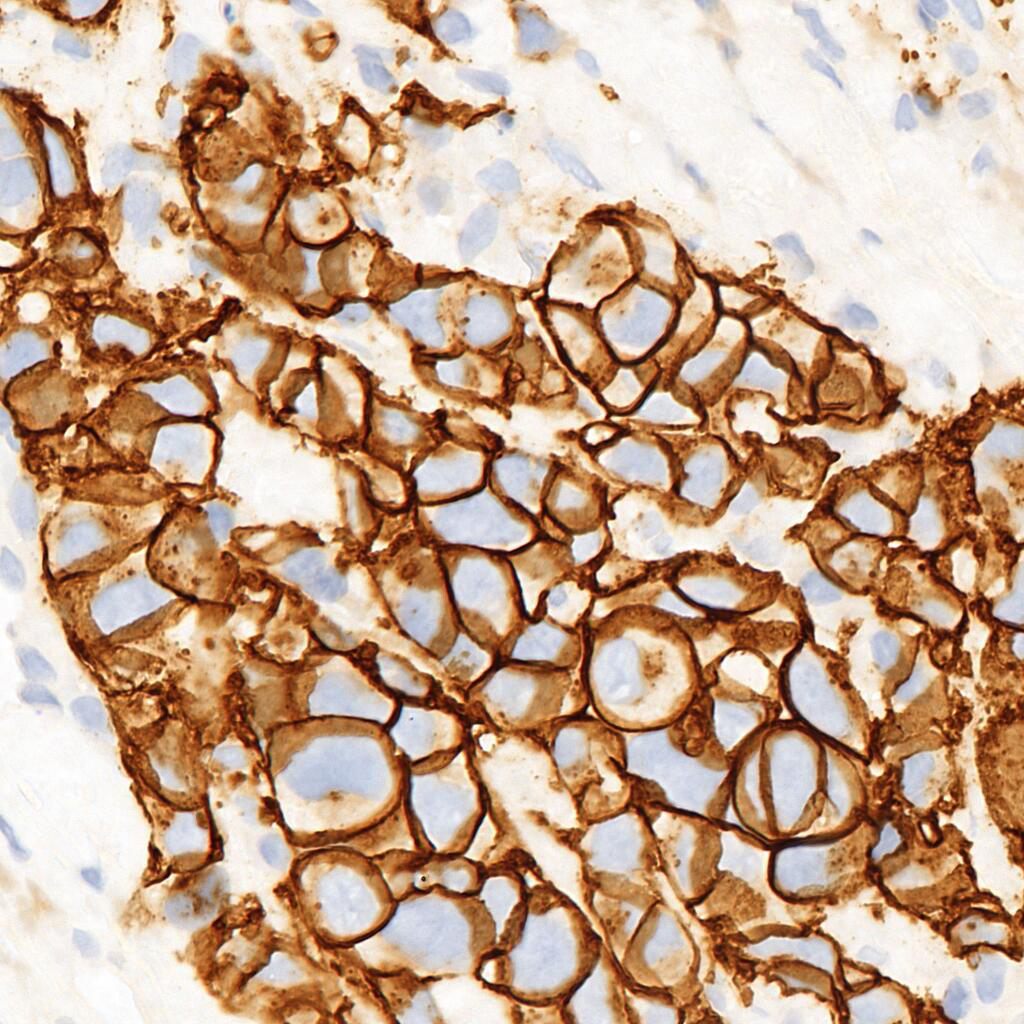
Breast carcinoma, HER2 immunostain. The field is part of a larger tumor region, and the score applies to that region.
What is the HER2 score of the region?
The region is positive for HER2 by immunohistochemistry (score 3+).